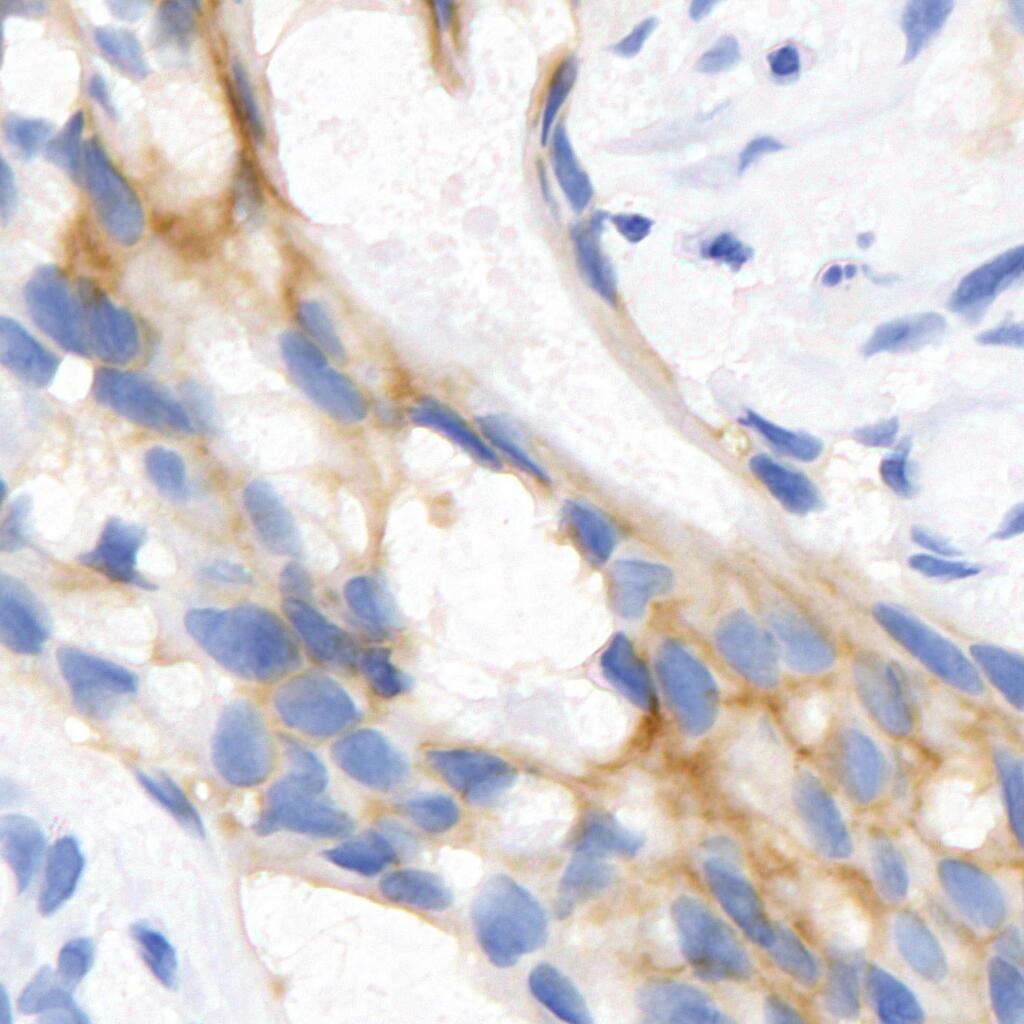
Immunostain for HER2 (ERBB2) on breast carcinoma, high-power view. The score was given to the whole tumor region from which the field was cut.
{"region_her2_ihc_score": "1+", "interpretation": "negative"}